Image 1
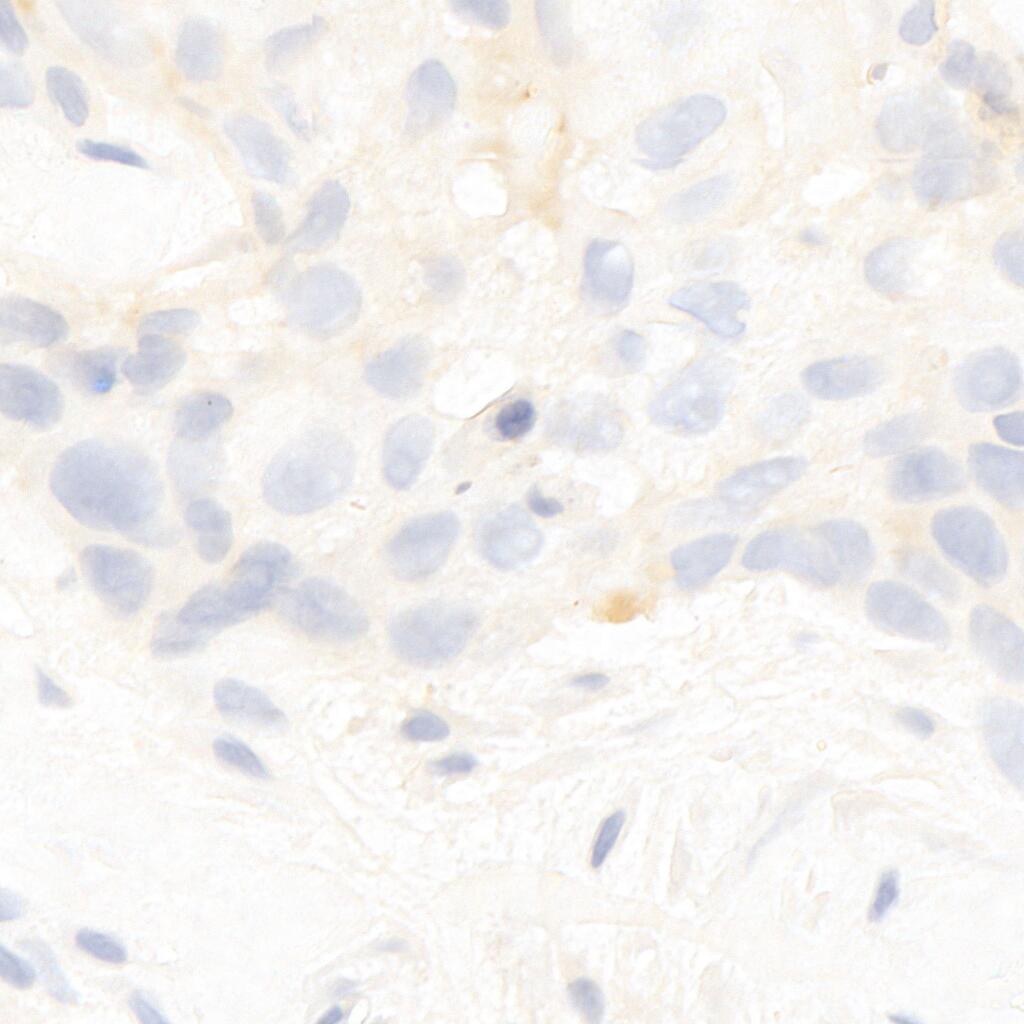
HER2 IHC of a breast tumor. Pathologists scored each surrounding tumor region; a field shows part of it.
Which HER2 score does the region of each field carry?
The region is negative for HER2 by immunohistochemistry (score 0).
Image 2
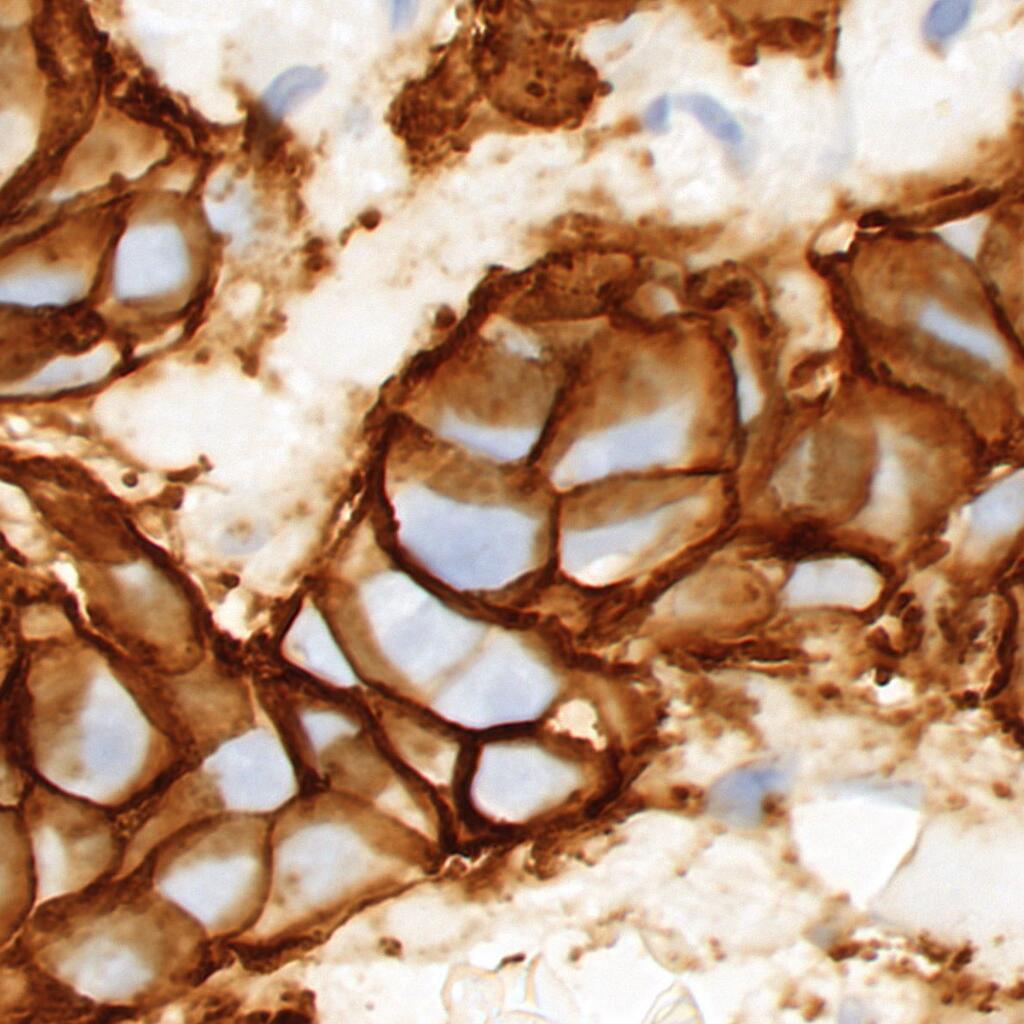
IHC score of the tumor region: 3+, positive.
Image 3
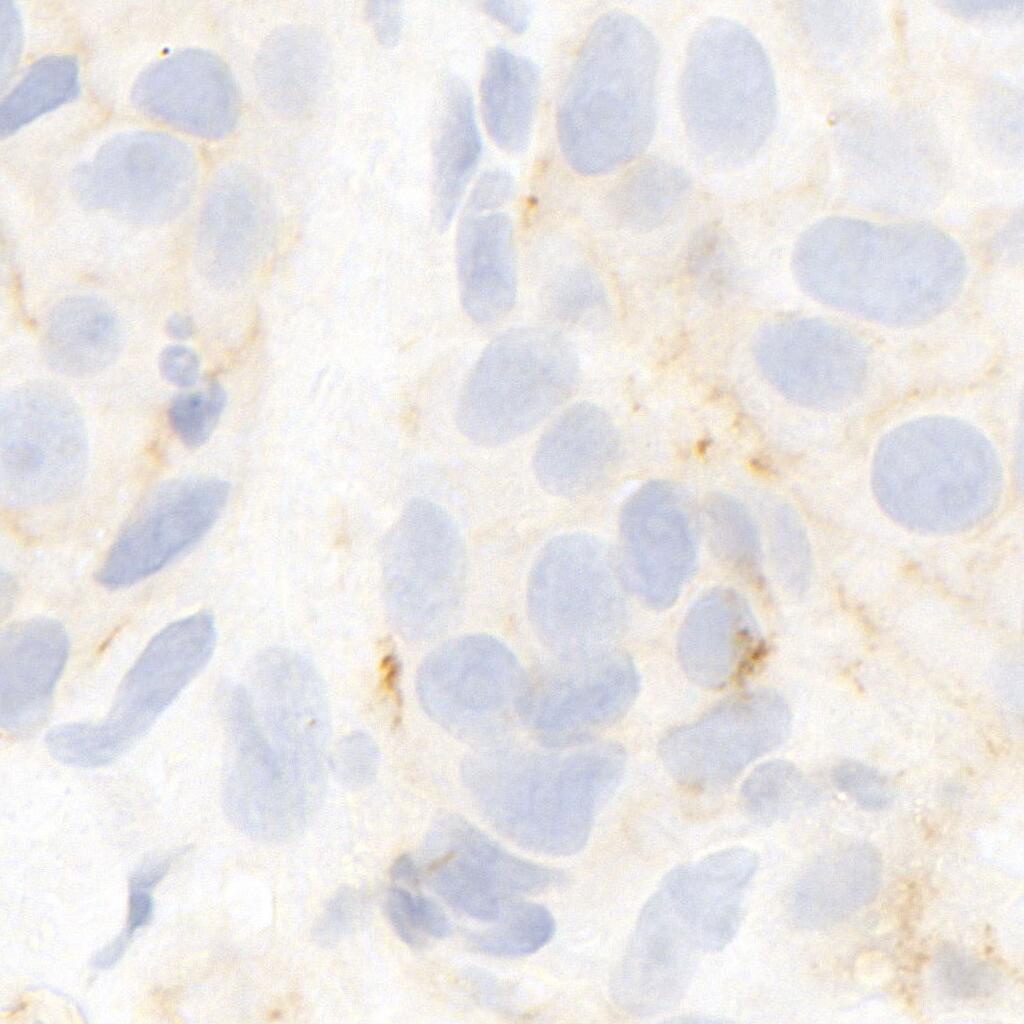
The region scores 1+, which is negative.
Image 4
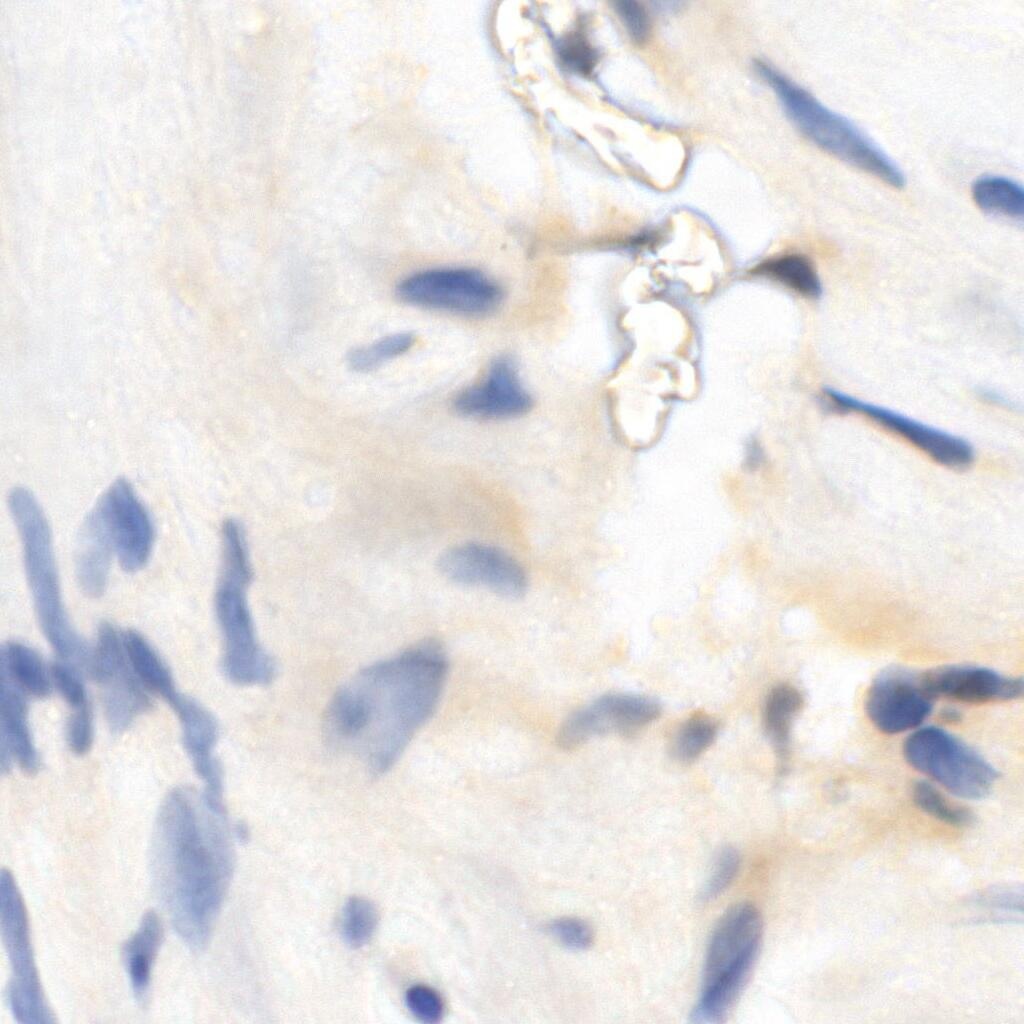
HER2 score of the region: 0 (negative).